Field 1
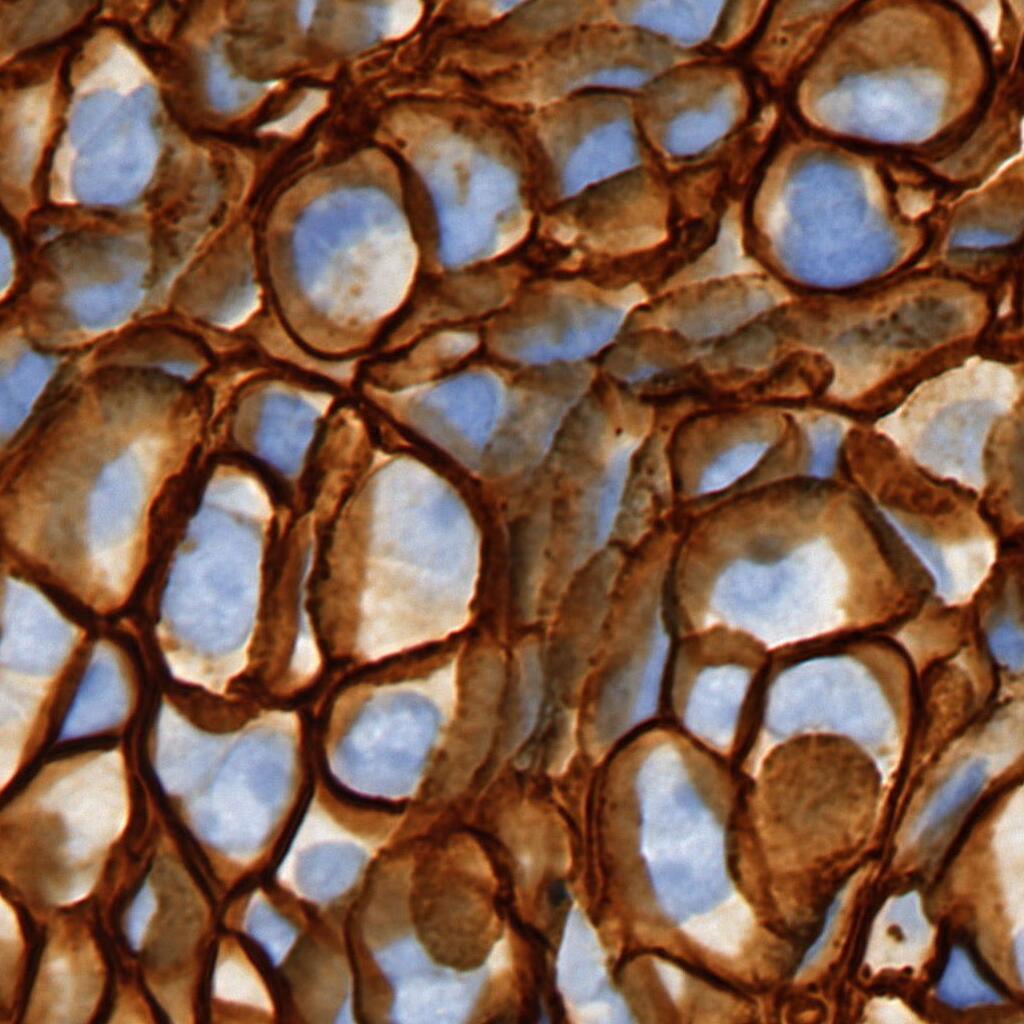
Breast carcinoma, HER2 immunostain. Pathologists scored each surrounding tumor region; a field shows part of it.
The region scores 3+, which is positive.
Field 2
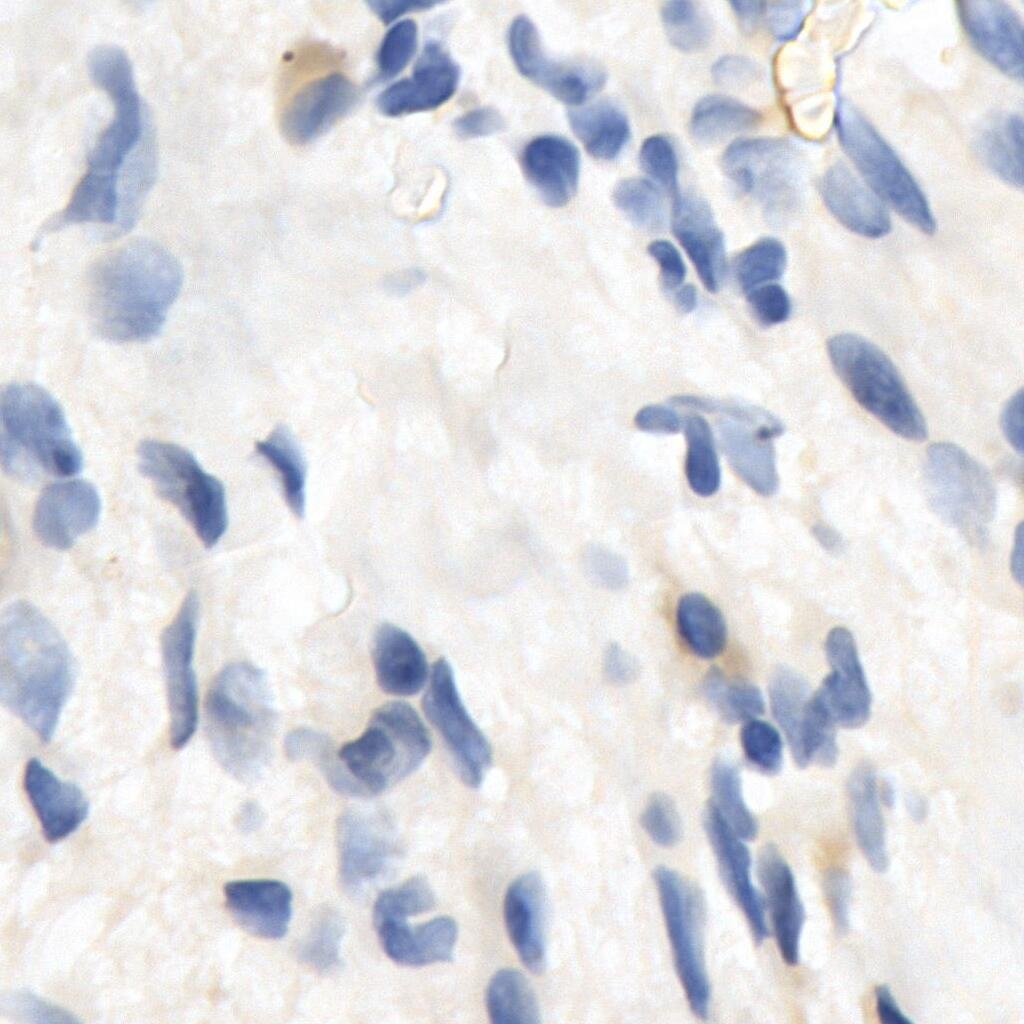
IHC score of the tumor region: 0, negative.